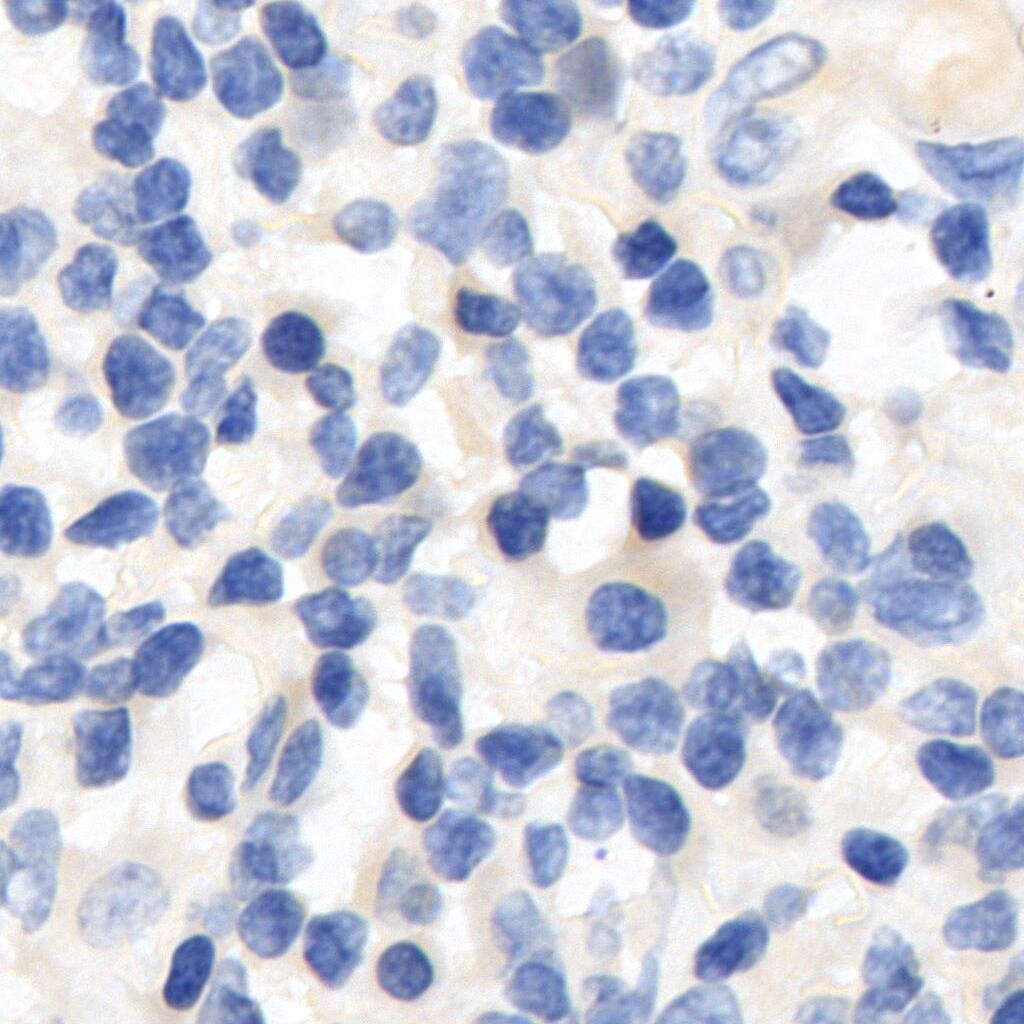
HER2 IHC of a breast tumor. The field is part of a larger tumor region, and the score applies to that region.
Region's HER2 IHC score: 0
Interpretation: negative